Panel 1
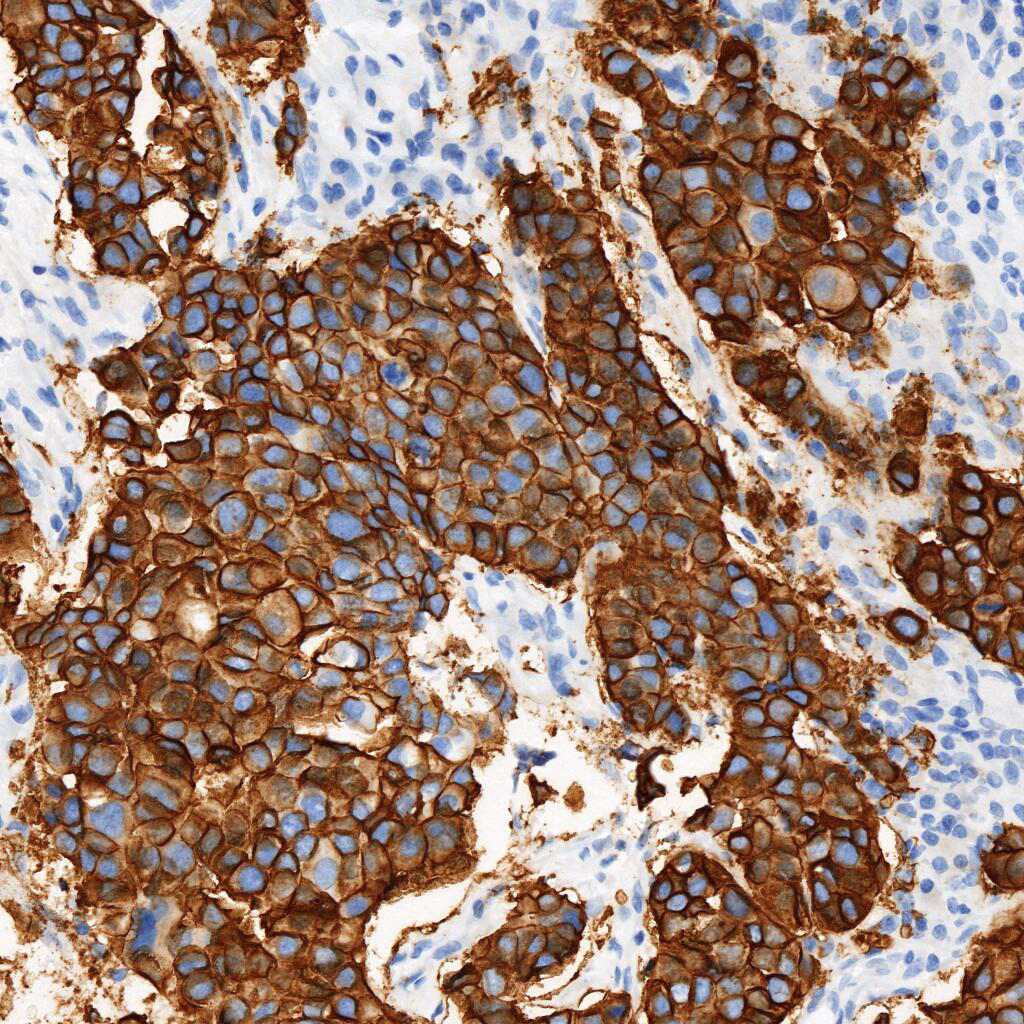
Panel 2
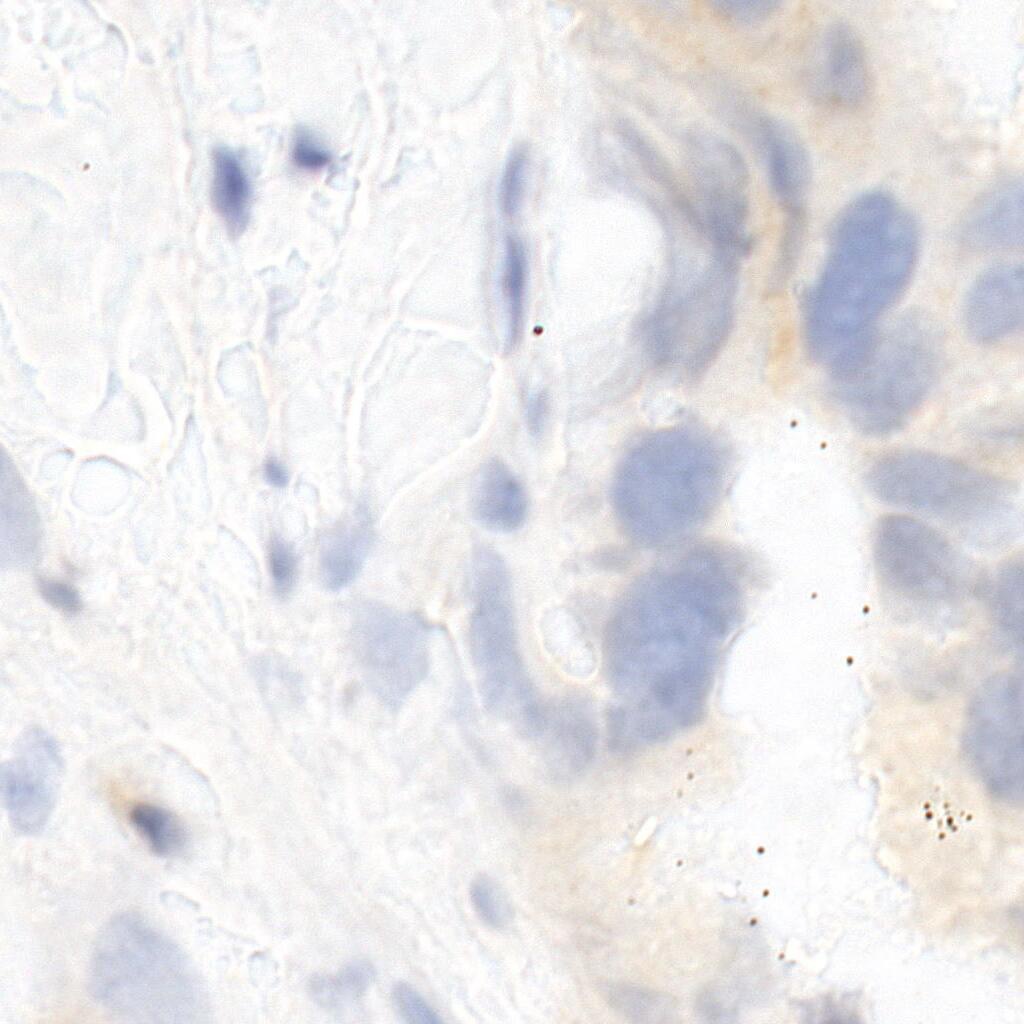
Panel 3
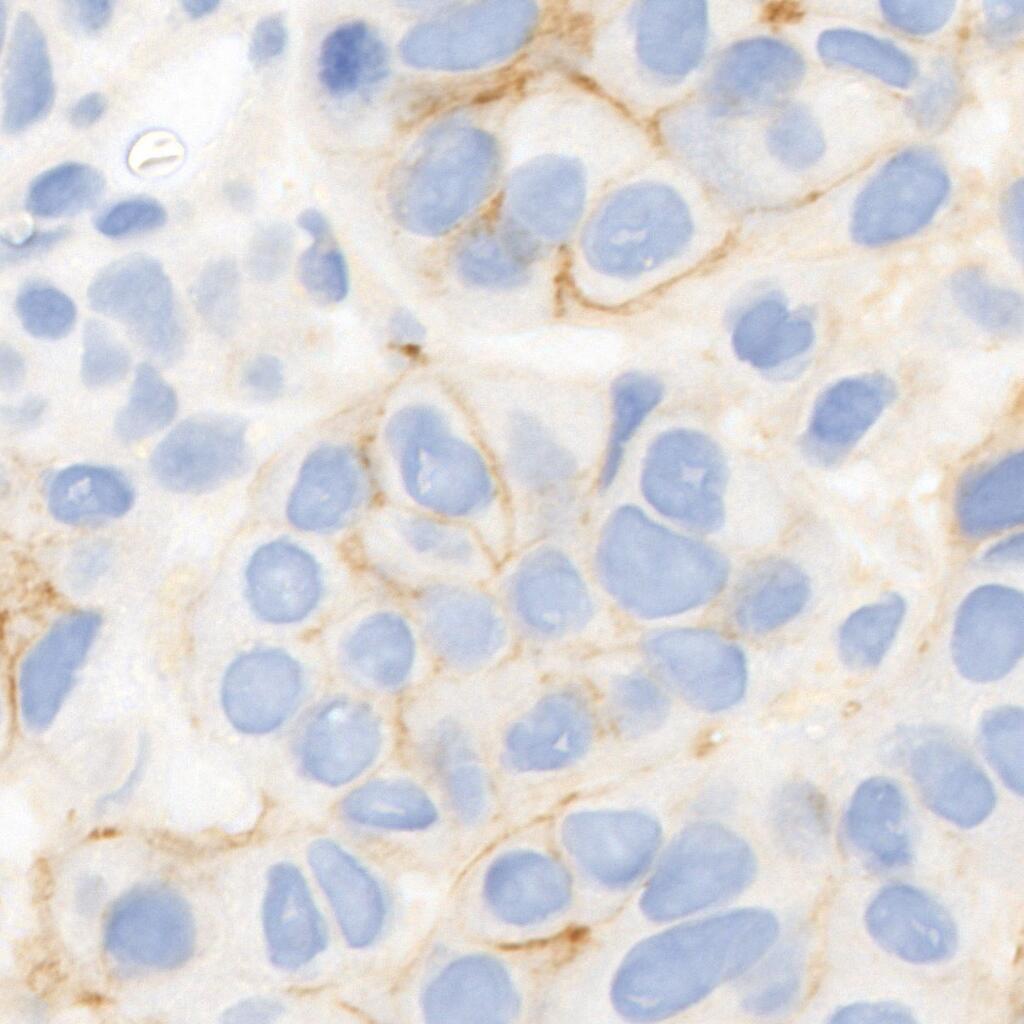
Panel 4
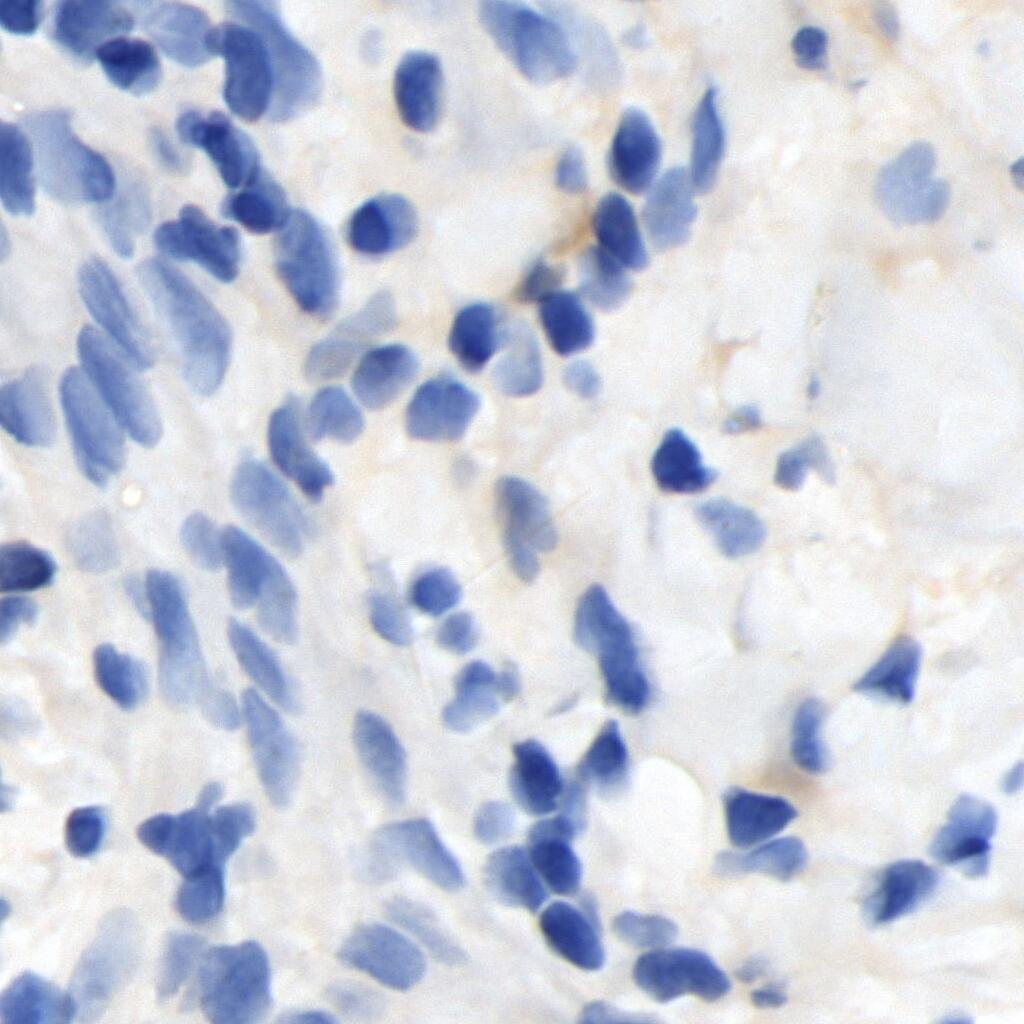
HER2 IHC of a breast tumor.
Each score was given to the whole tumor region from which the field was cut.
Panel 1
Region's HER2 IHC score: 3+ (positive).
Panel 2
The region scores 0, which is negative.
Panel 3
The region scores 1+, a score defined as faint or weak, incomplete membrane staining. The result is negative.
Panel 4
The region scores 0, which is negative.